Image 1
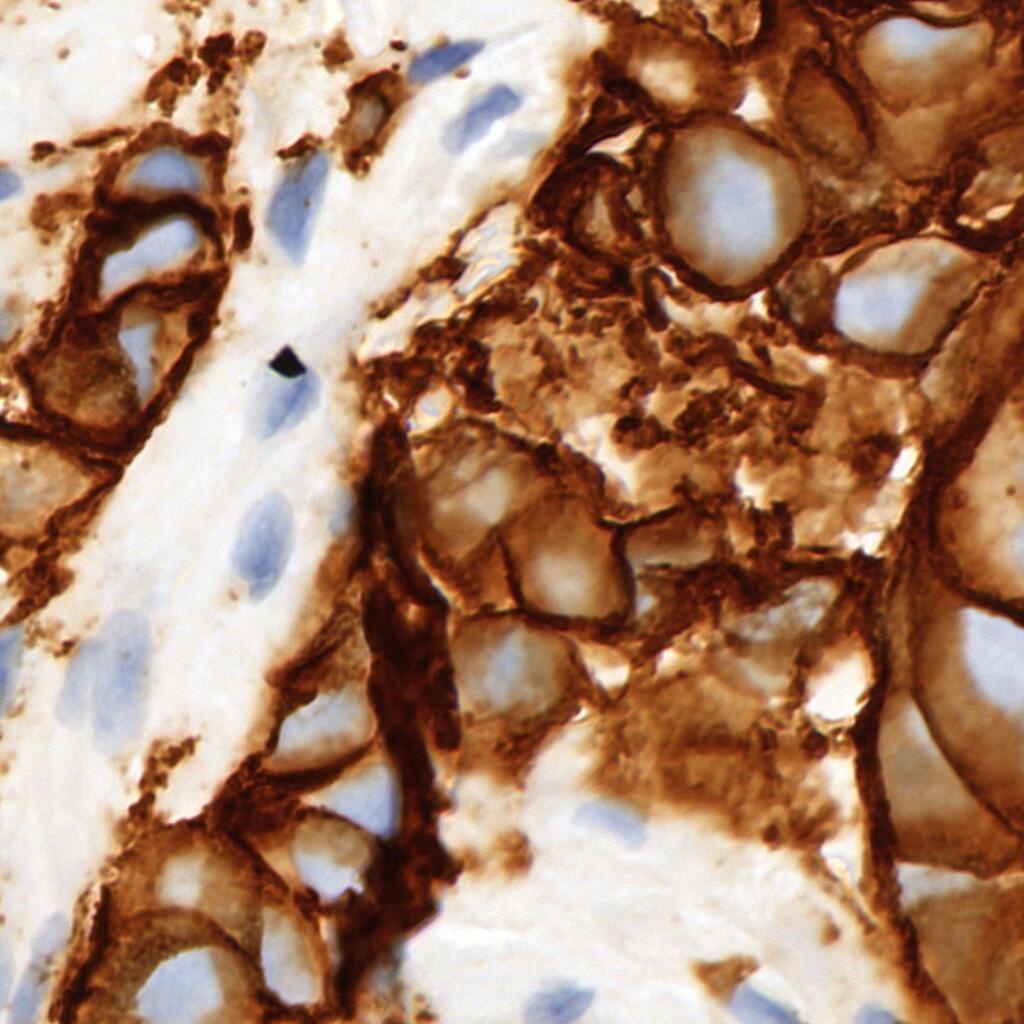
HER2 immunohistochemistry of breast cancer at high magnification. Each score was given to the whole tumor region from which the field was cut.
IHC score of the tumor region: 3+
Interpretation: positive
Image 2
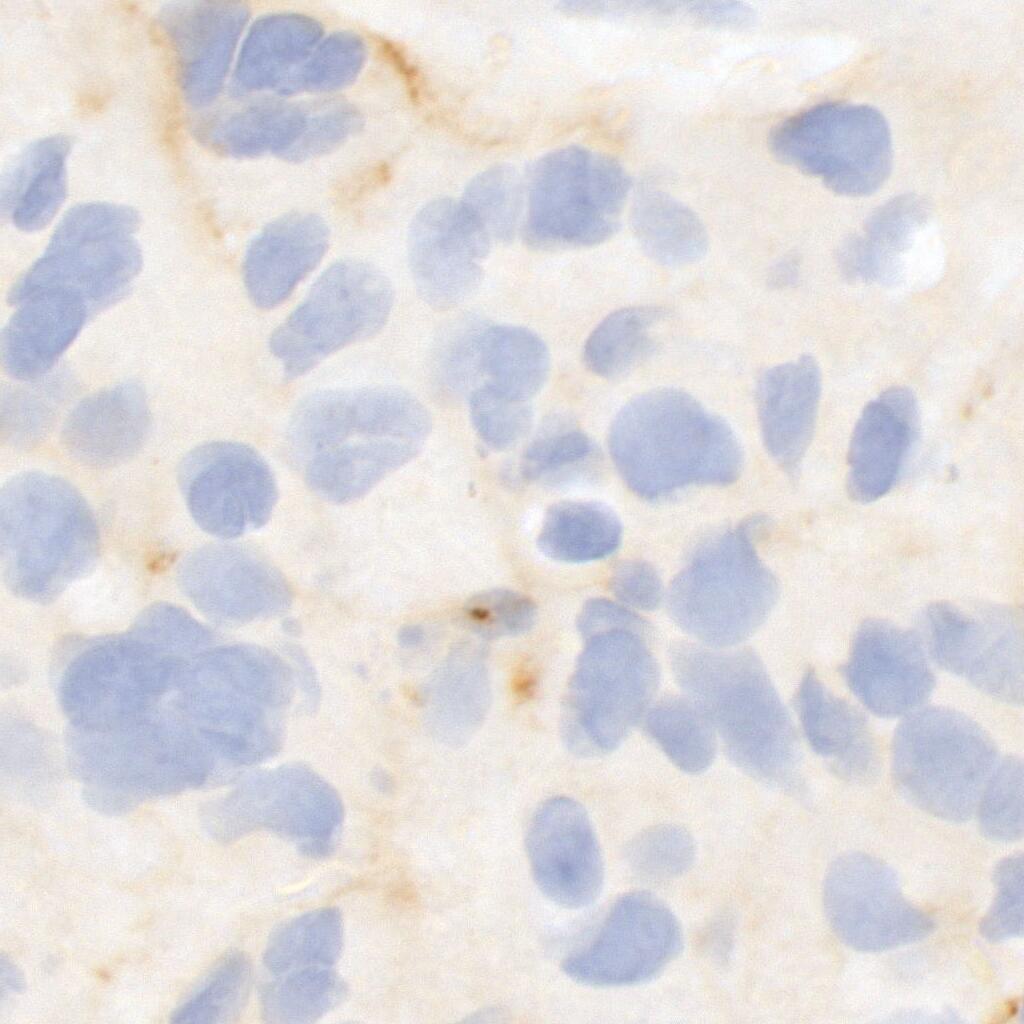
HER2 score of the region: 1+
Interpretation: negative
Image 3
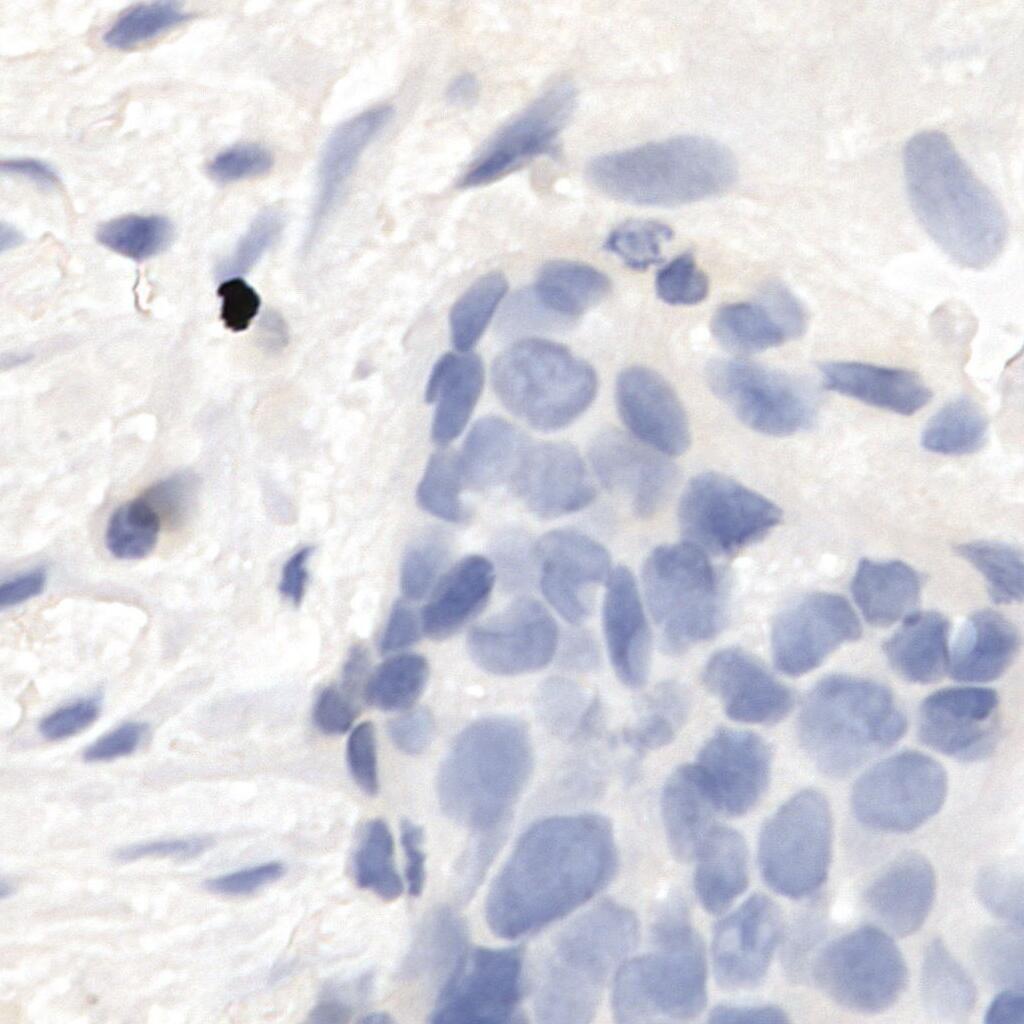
IHC score of the tumor region: 0
Interpretation: negative